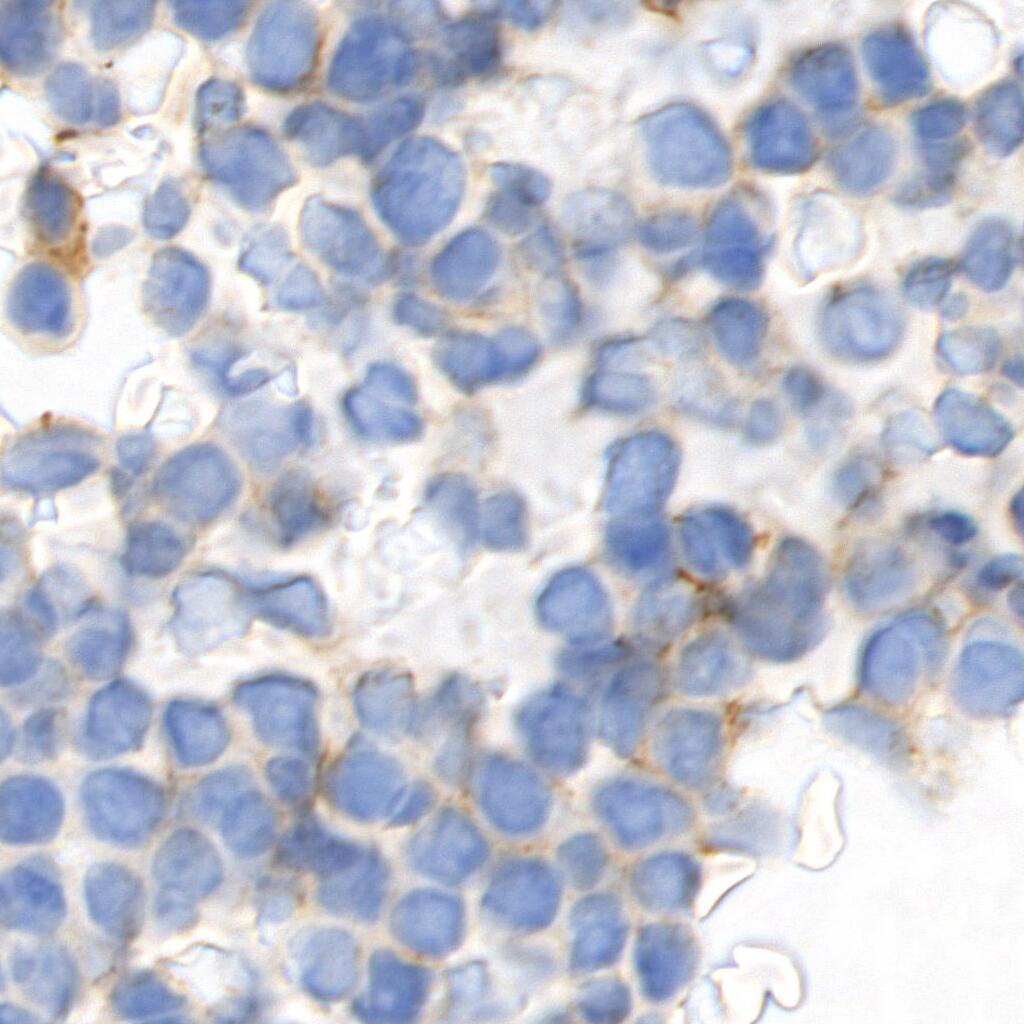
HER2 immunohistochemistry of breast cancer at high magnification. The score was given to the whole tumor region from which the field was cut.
{"region_her2_score": "1+", "interpretation": "negative"}